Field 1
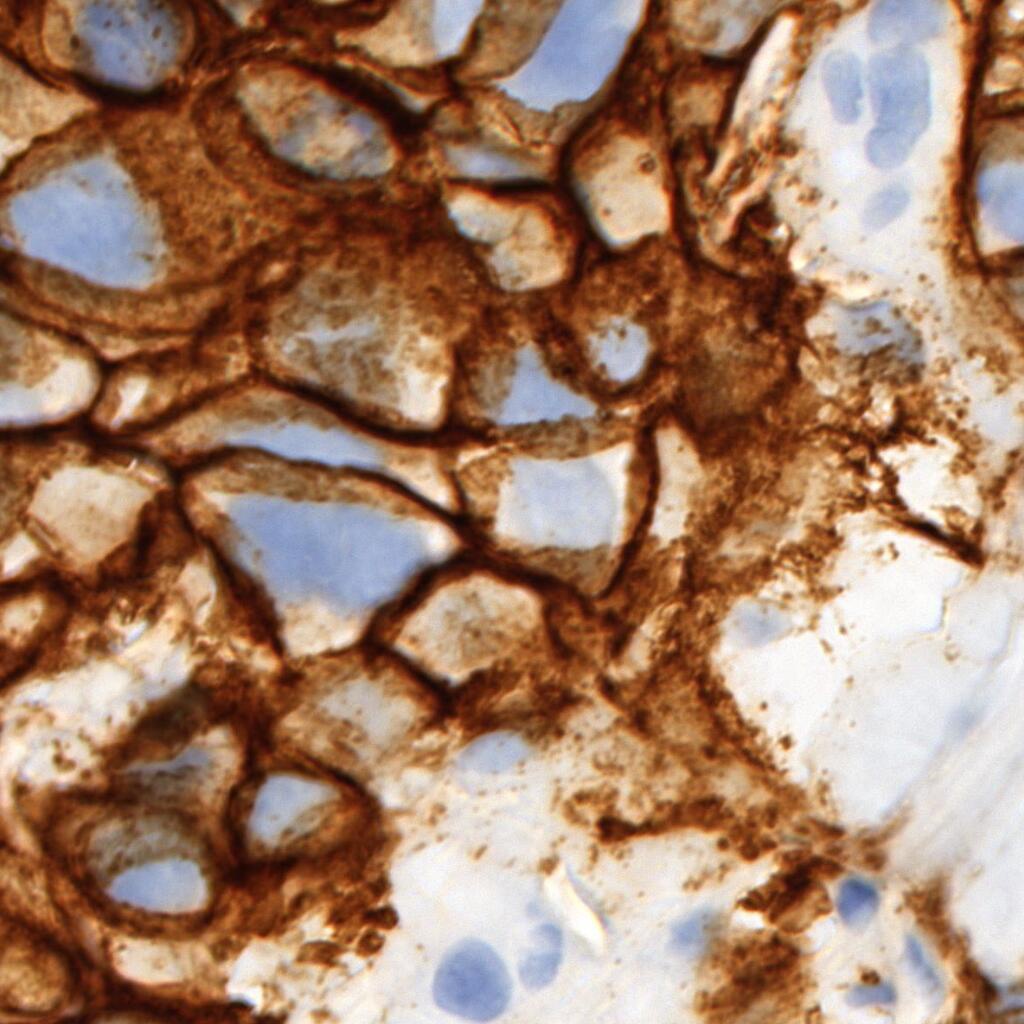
Breast carcinoma, HER2 immunostain.
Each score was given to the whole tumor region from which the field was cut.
The region scores 3+, a score defined as strong, complete circumferential membrane staining in more than 10% of tumor cells. The result is positive.
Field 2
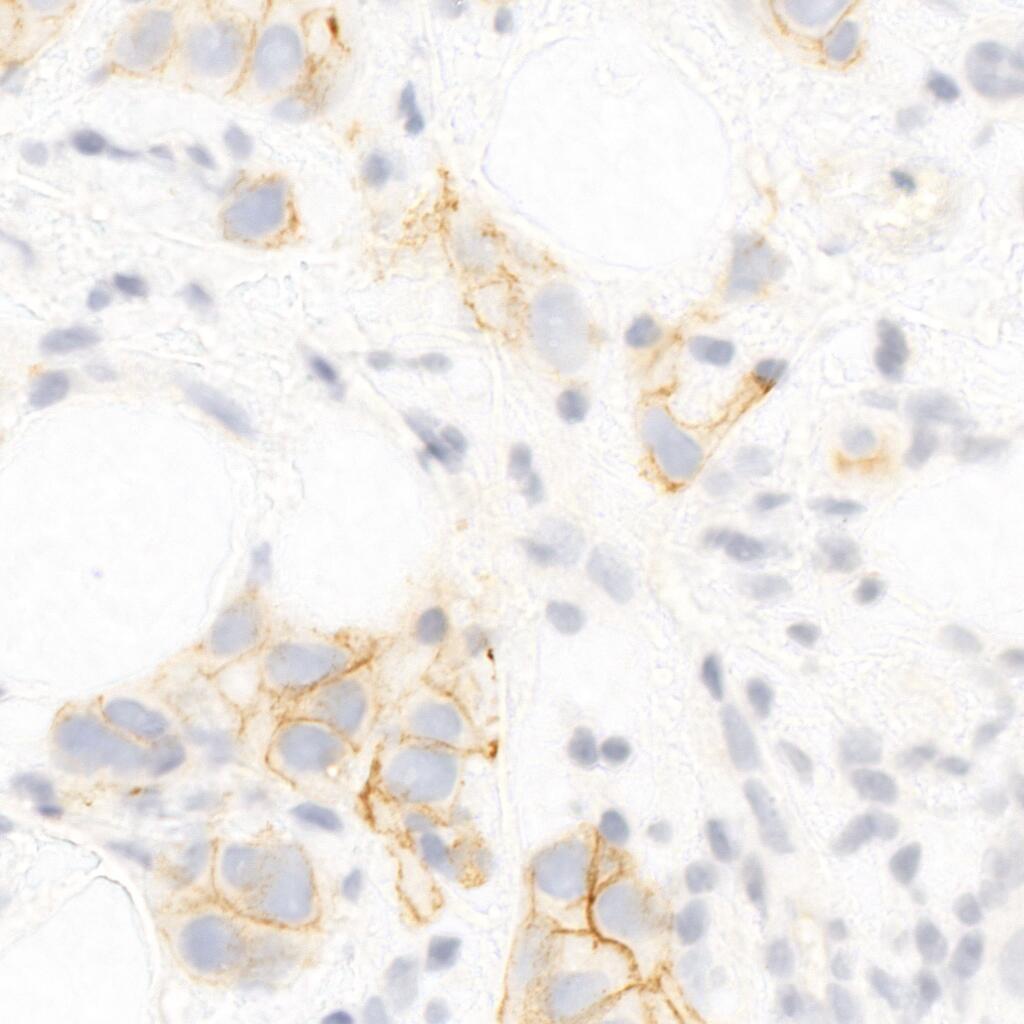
HER2 score of the region: 1+ (negative).